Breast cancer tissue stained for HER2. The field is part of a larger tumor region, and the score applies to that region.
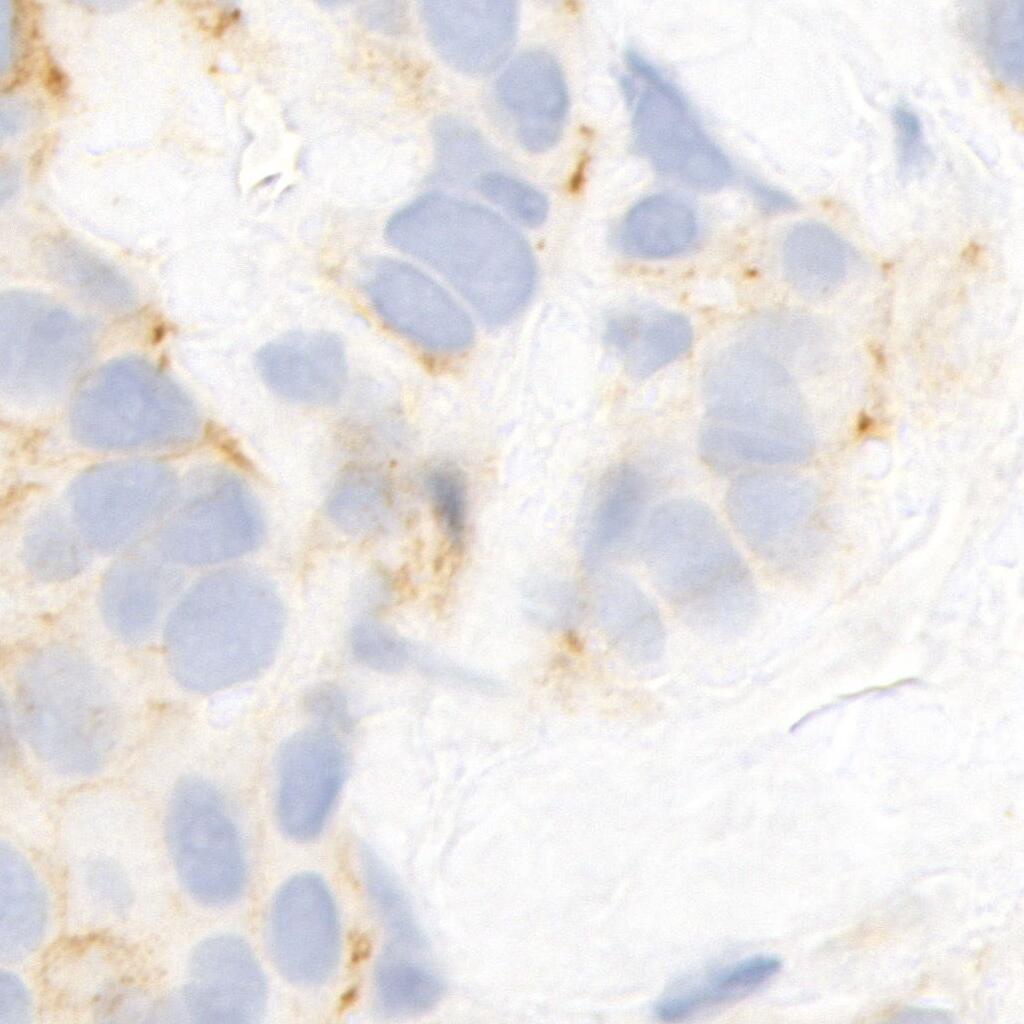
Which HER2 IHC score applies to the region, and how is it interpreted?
IHC score of the tumor region: 1+, negative. This score means faint or weak, incomplete membrane staining. A patient's HER2 score is read over the whole tumor, not one field.